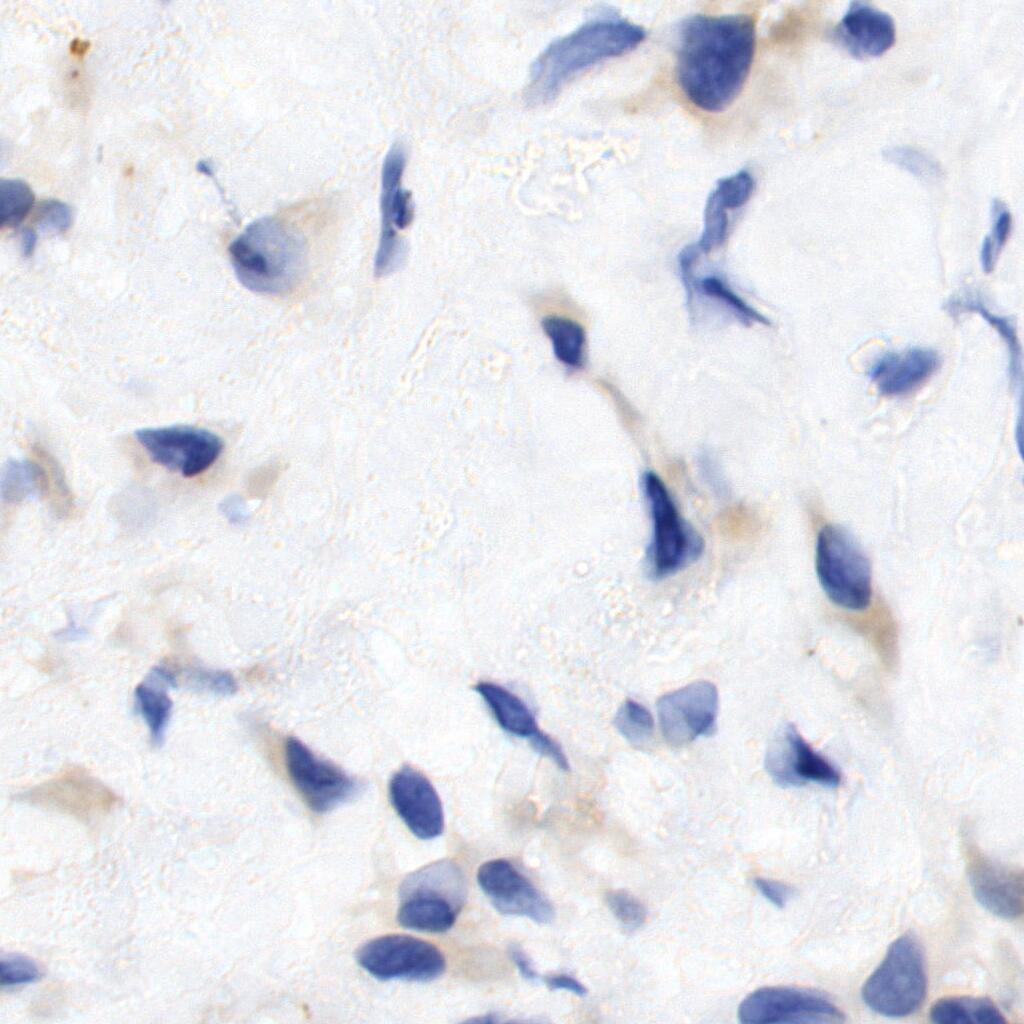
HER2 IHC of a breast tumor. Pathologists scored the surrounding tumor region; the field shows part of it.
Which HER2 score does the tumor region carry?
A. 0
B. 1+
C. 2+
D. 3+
A. 0